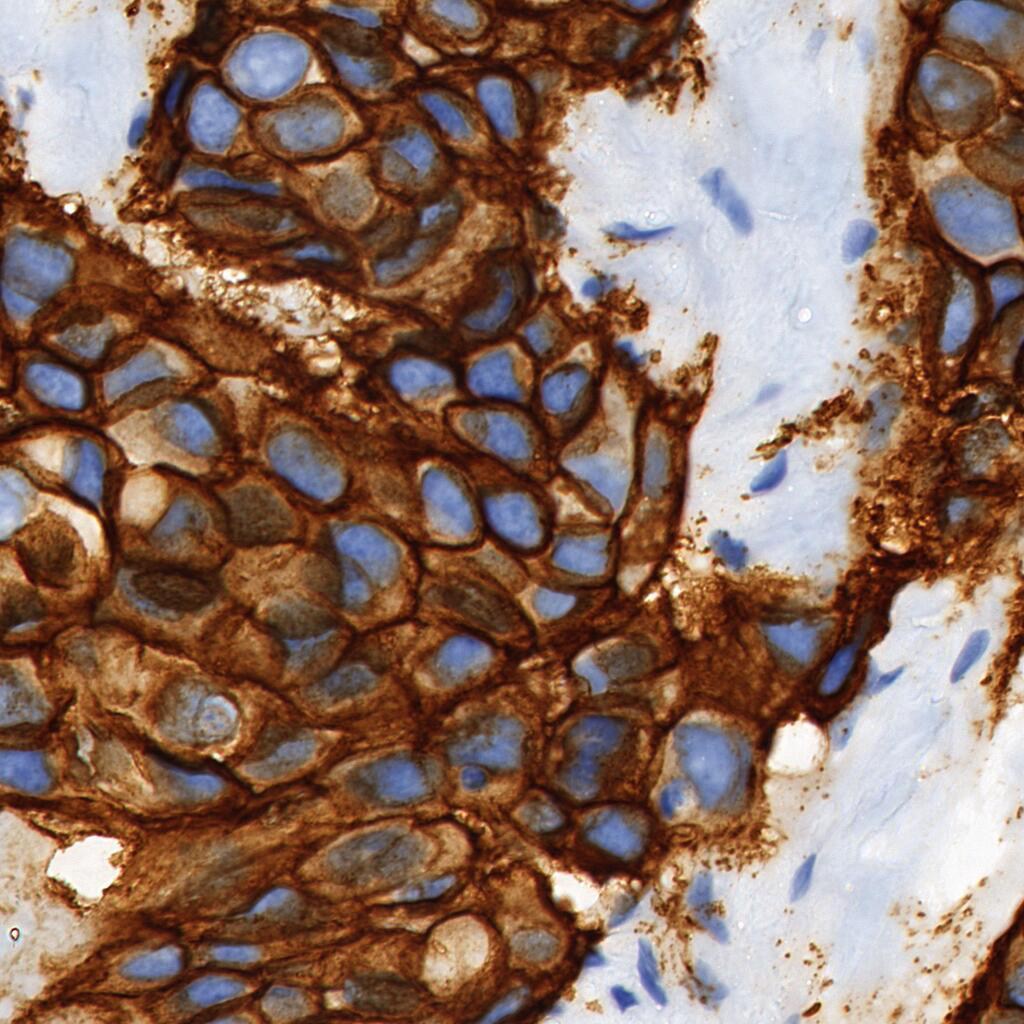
HER2 IHC of a breast tumor.
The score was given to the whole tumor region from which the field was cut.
HER2 score of the region: 3+, positive. This score means intense, complete circumferential membrane staining in over 10% of tumor cells. One field does not decide a patient's score, which is read over all tumor cells in the specimen.